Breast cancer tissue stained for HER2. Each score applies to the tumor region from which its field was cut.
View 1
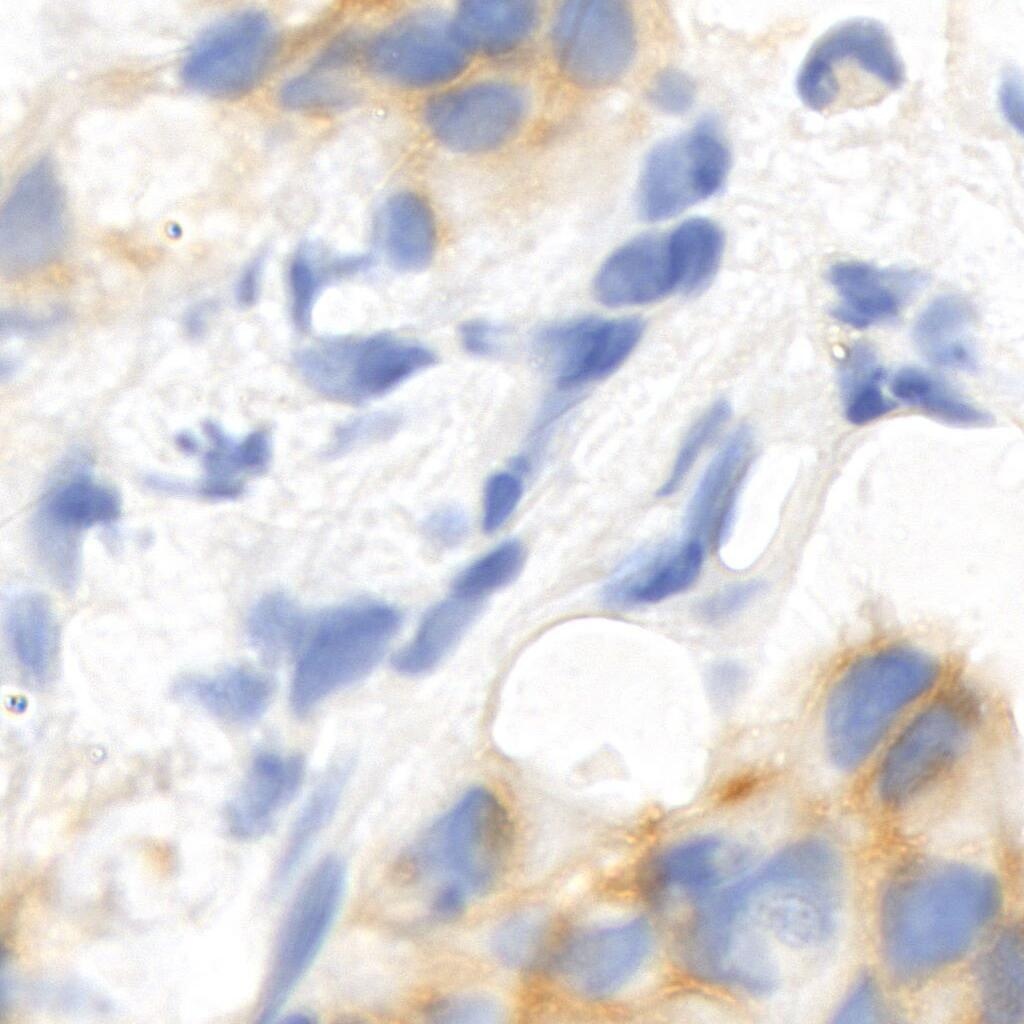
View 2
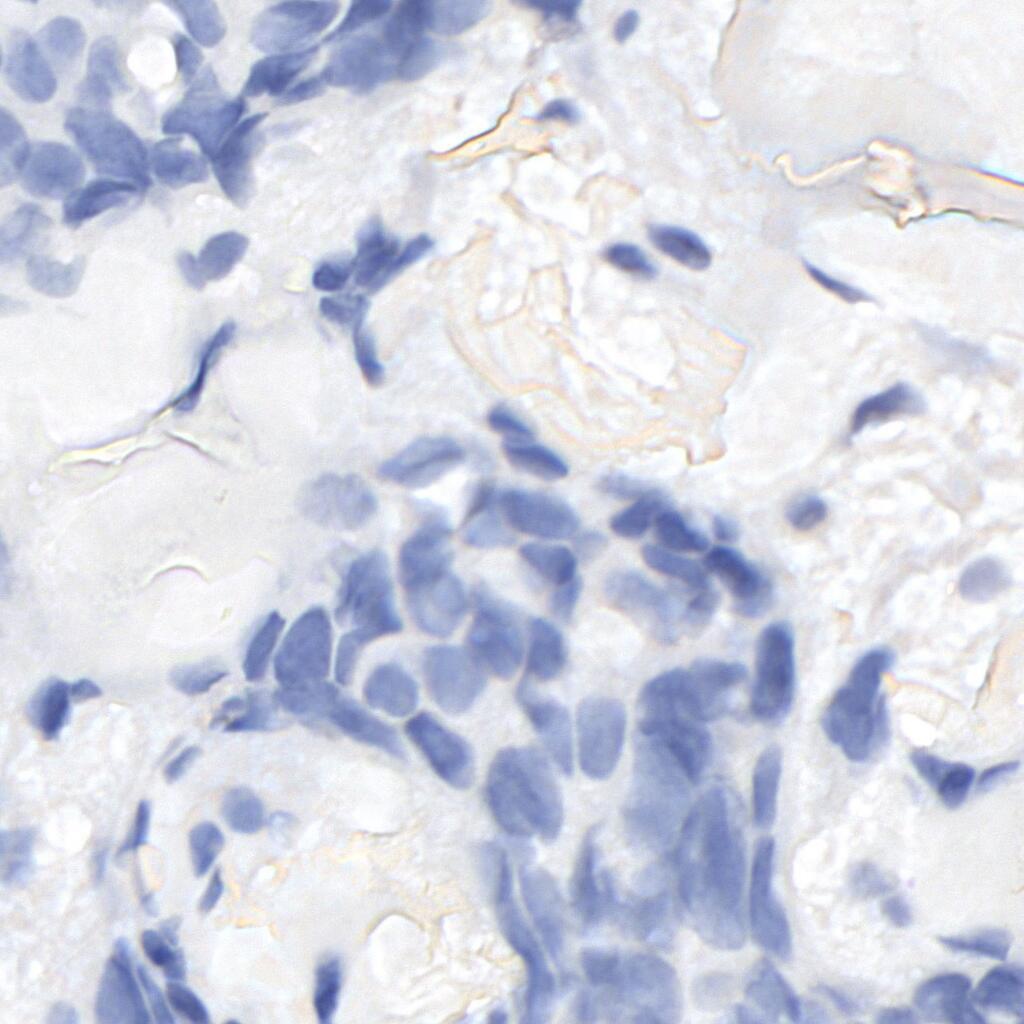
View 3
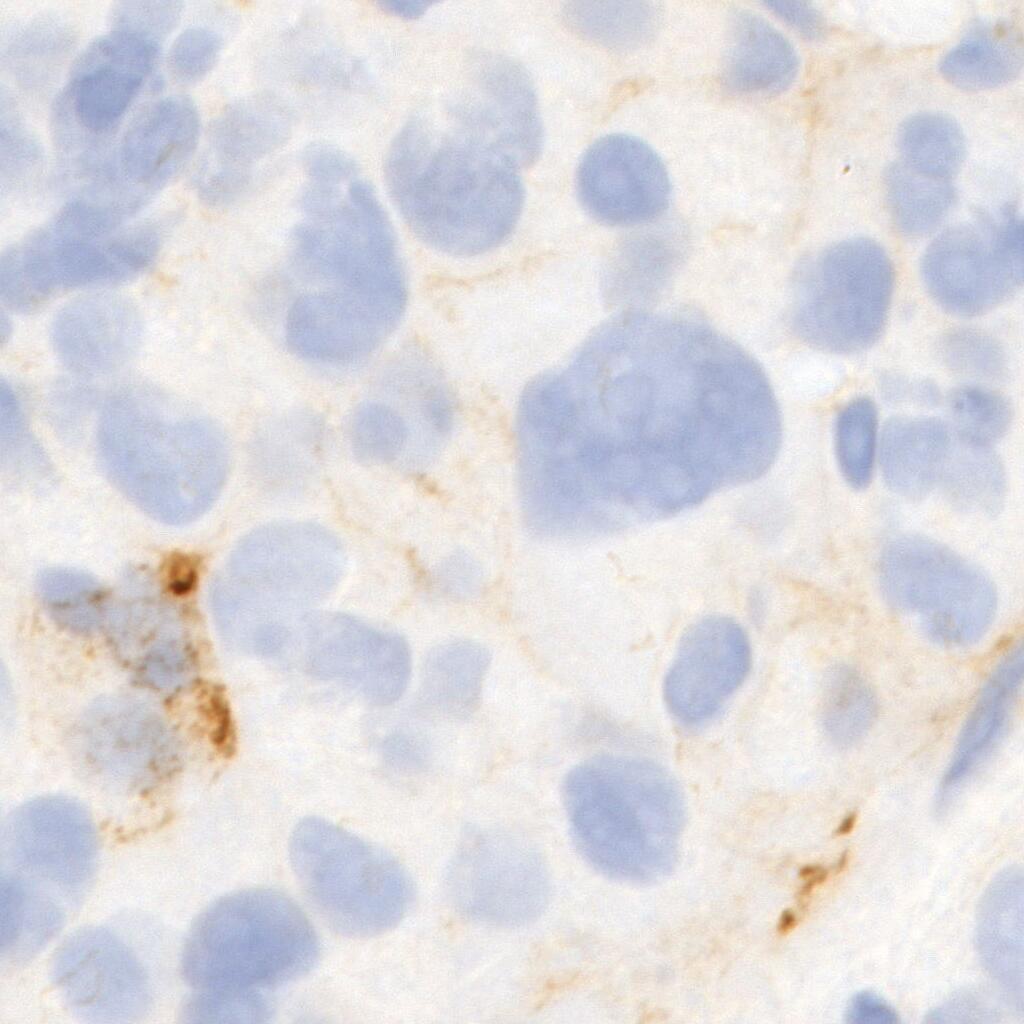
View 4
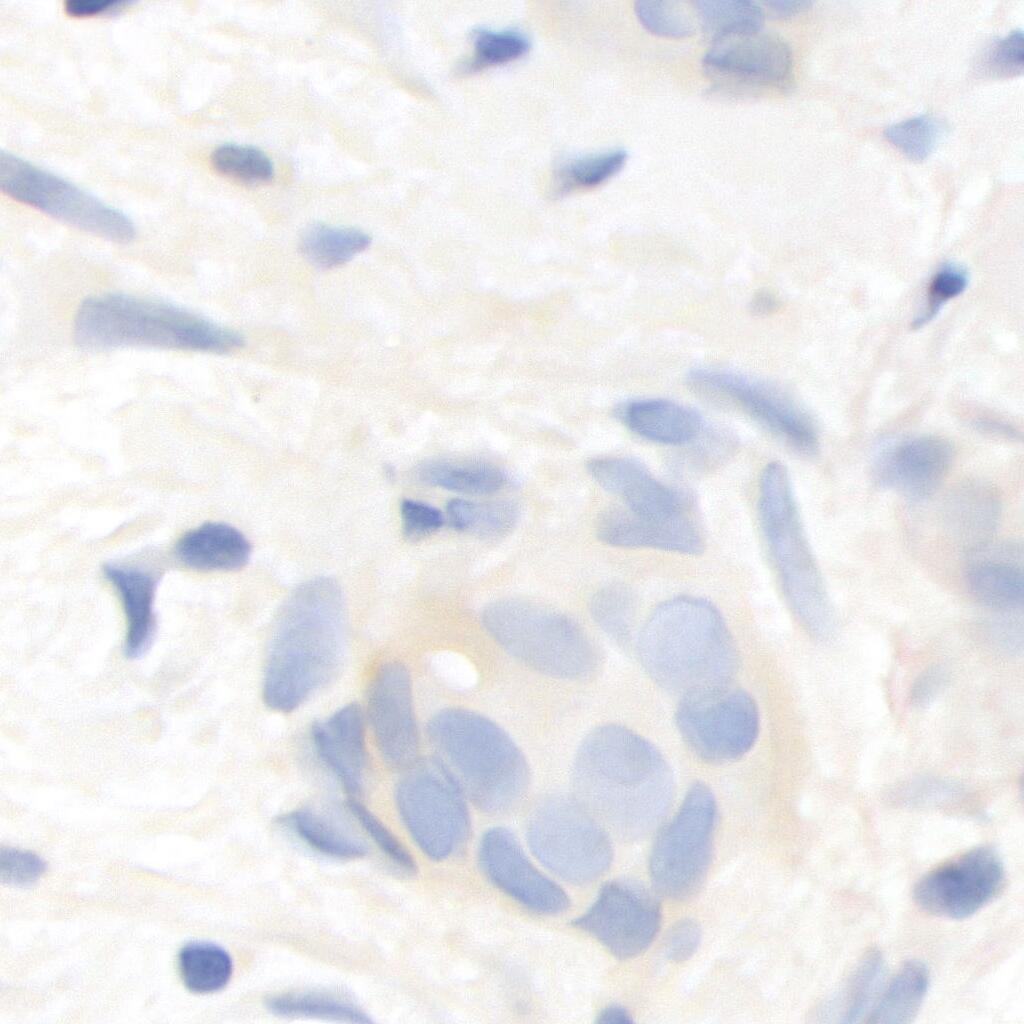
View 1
IHC score of the tumor region: 2+
Interpretation: equivocal
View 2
Region's HER2 IHC score: 0
Interpretation: negative
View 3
IHC score of the tumor region: 1+
Interpretation: negative
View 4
IHC score of the tumor region: 0
Interpretation: negative